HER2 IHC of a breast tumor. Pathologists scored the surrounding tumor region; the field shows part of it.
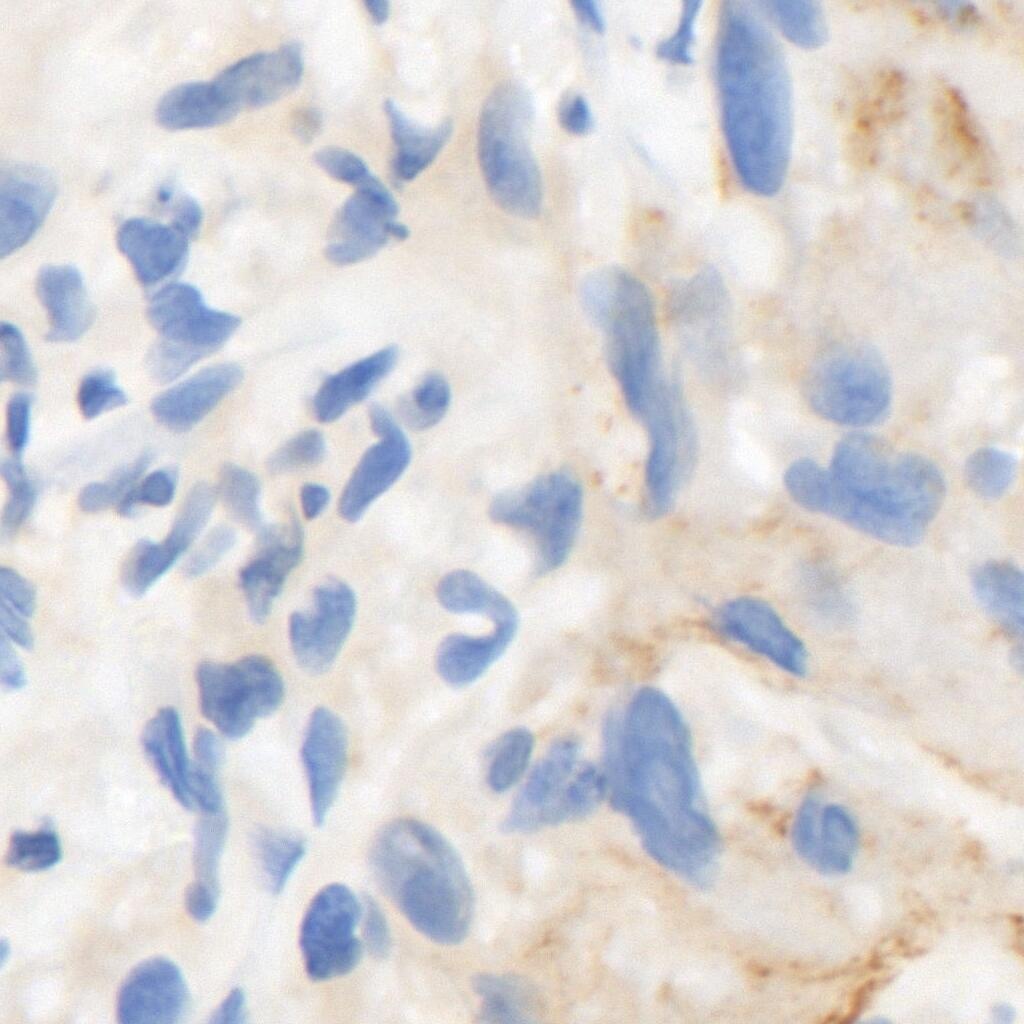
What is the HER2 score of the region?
HER2 score of the region: 0, negative.